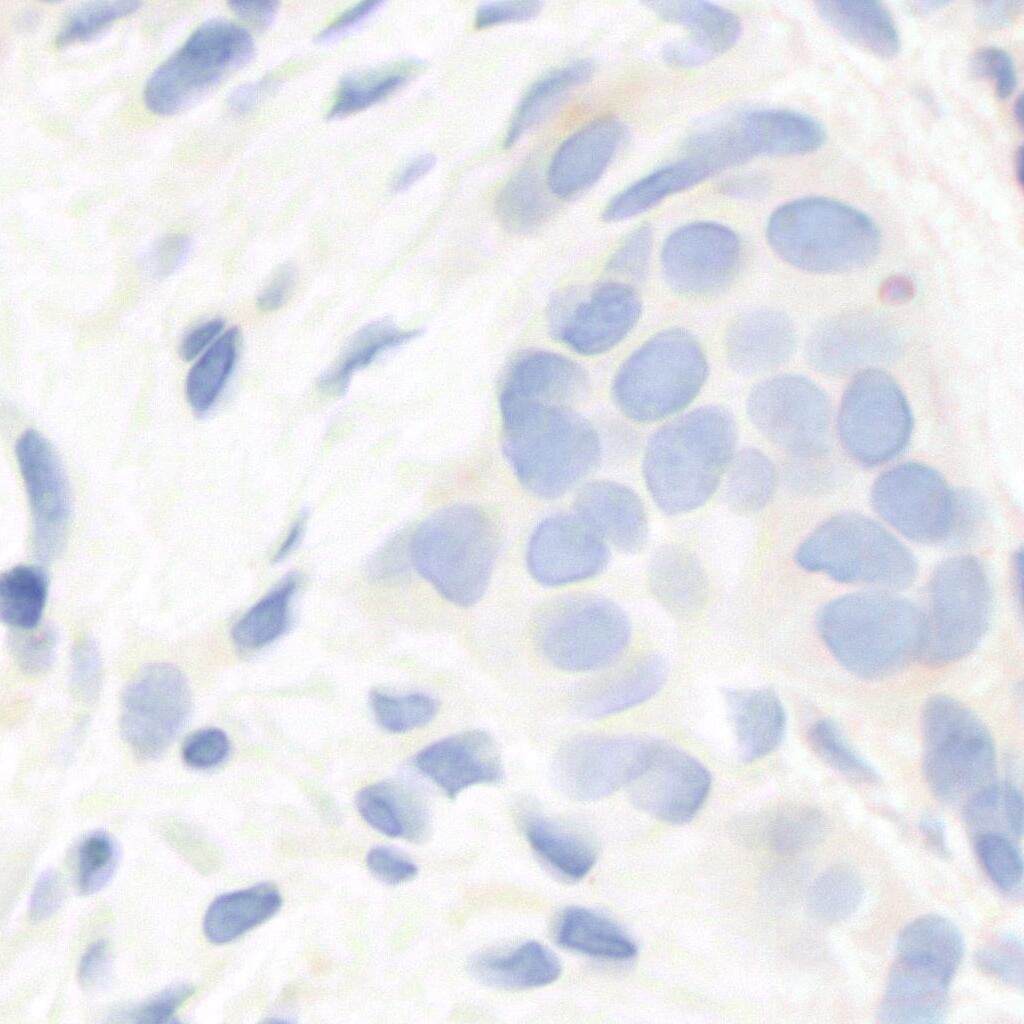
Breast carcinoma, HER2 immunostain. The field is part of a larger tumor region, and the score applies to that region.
IHC score of the tumor region: 0
Interpretation: negative